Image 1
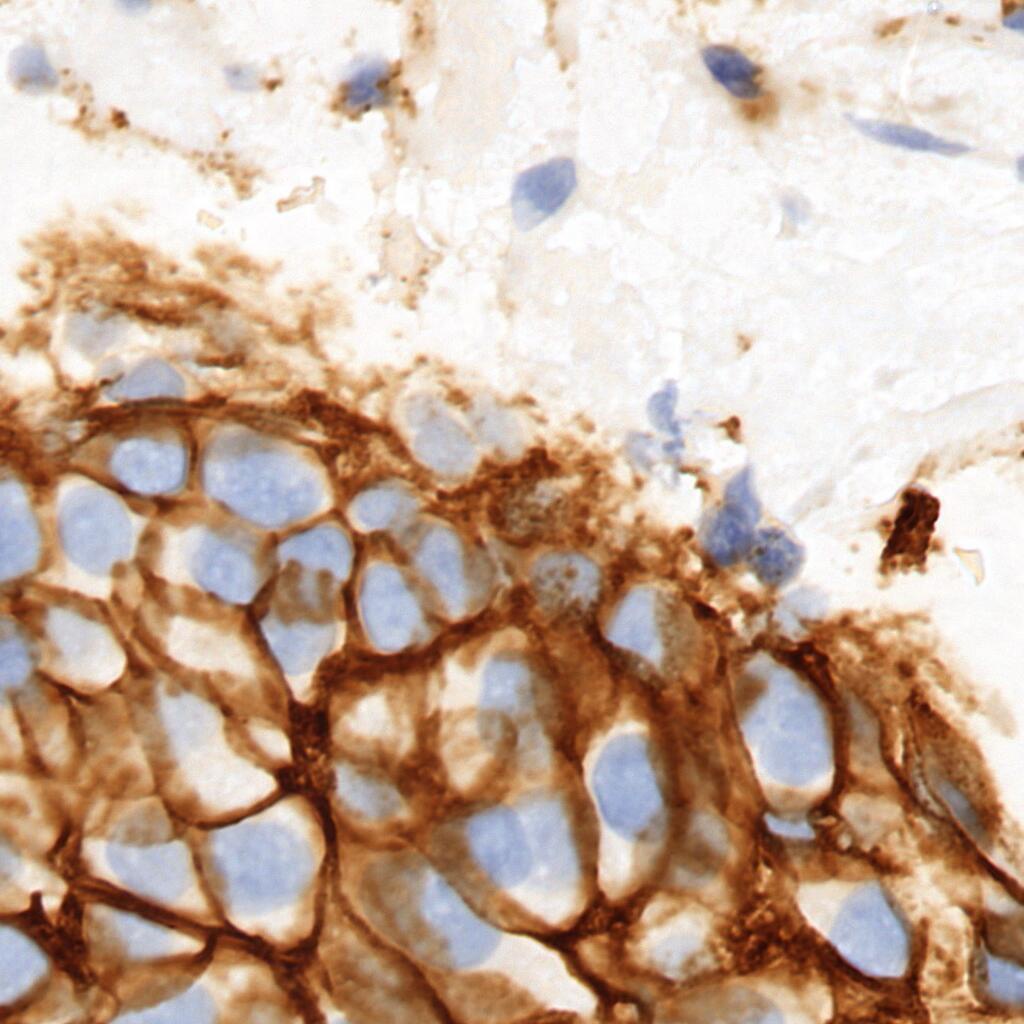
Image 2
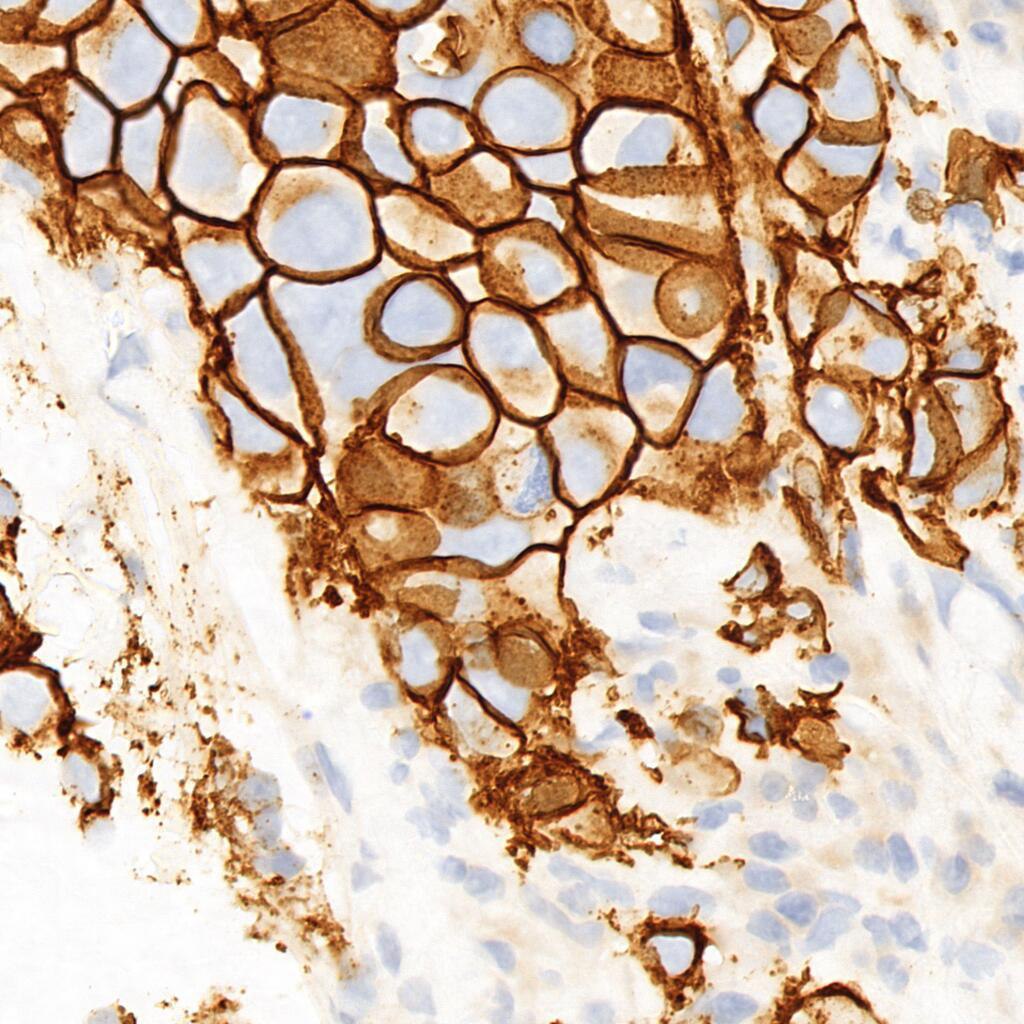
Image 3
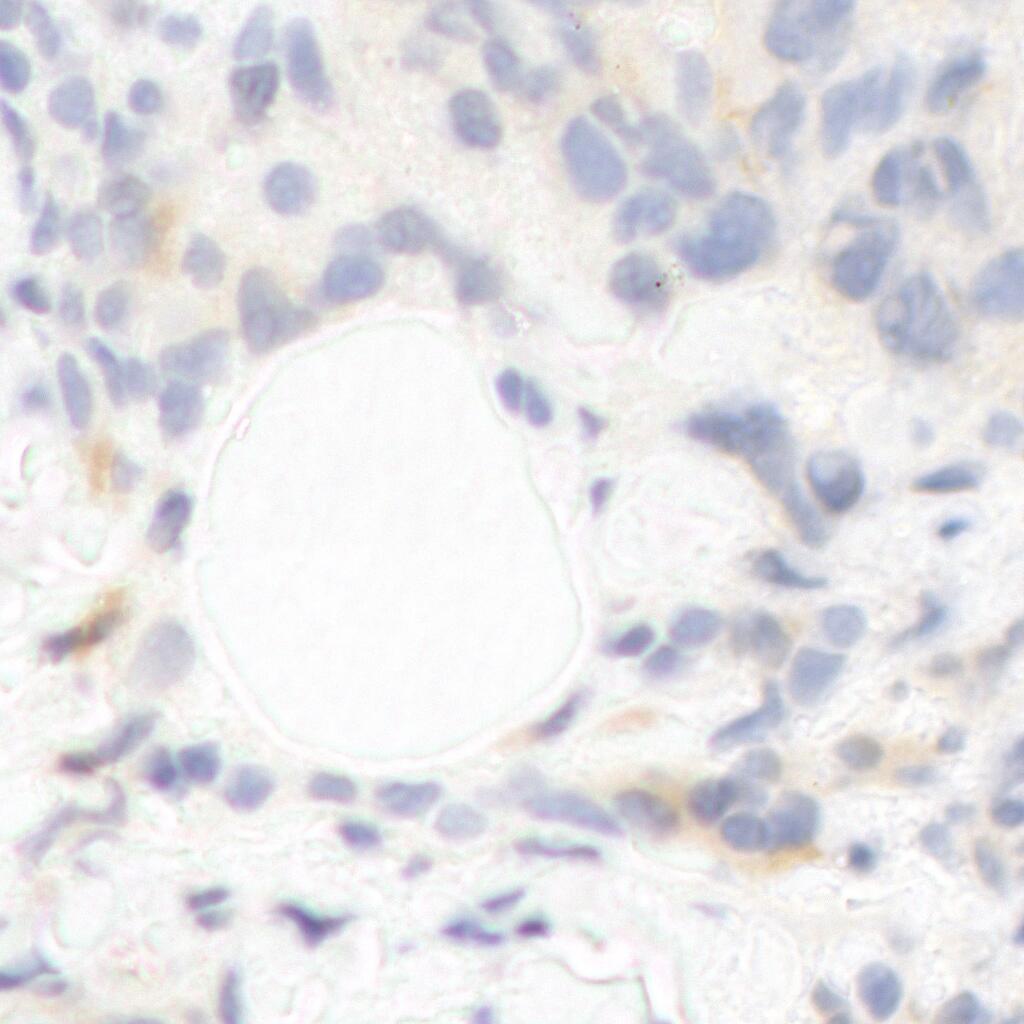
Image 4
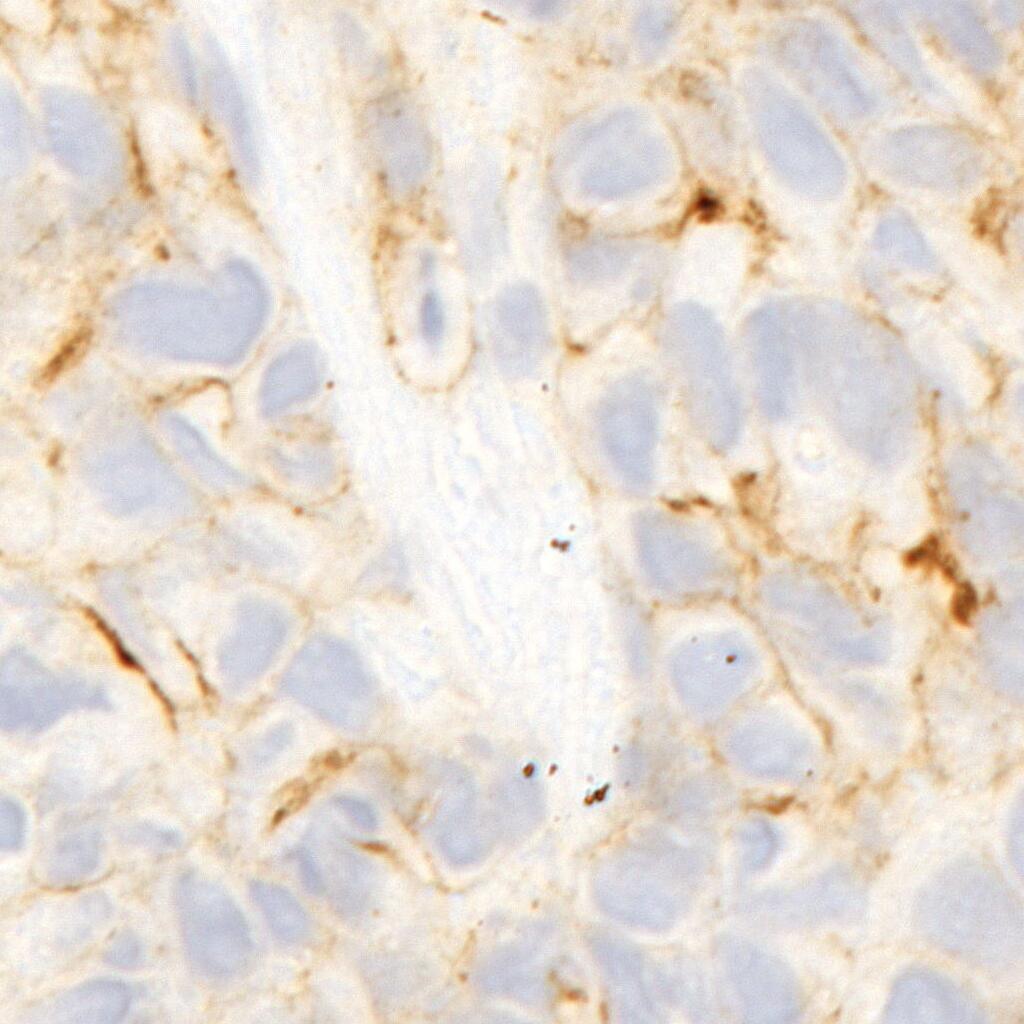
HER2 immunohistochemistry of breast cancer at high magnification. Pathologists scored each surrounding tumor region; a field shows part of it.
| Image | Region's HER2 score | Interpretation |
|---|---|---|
| 1 | 3+ | positive |
| 2 | 3+ | positive |
| 3 | 0 | negative |
| 4 | 1+ | negative |